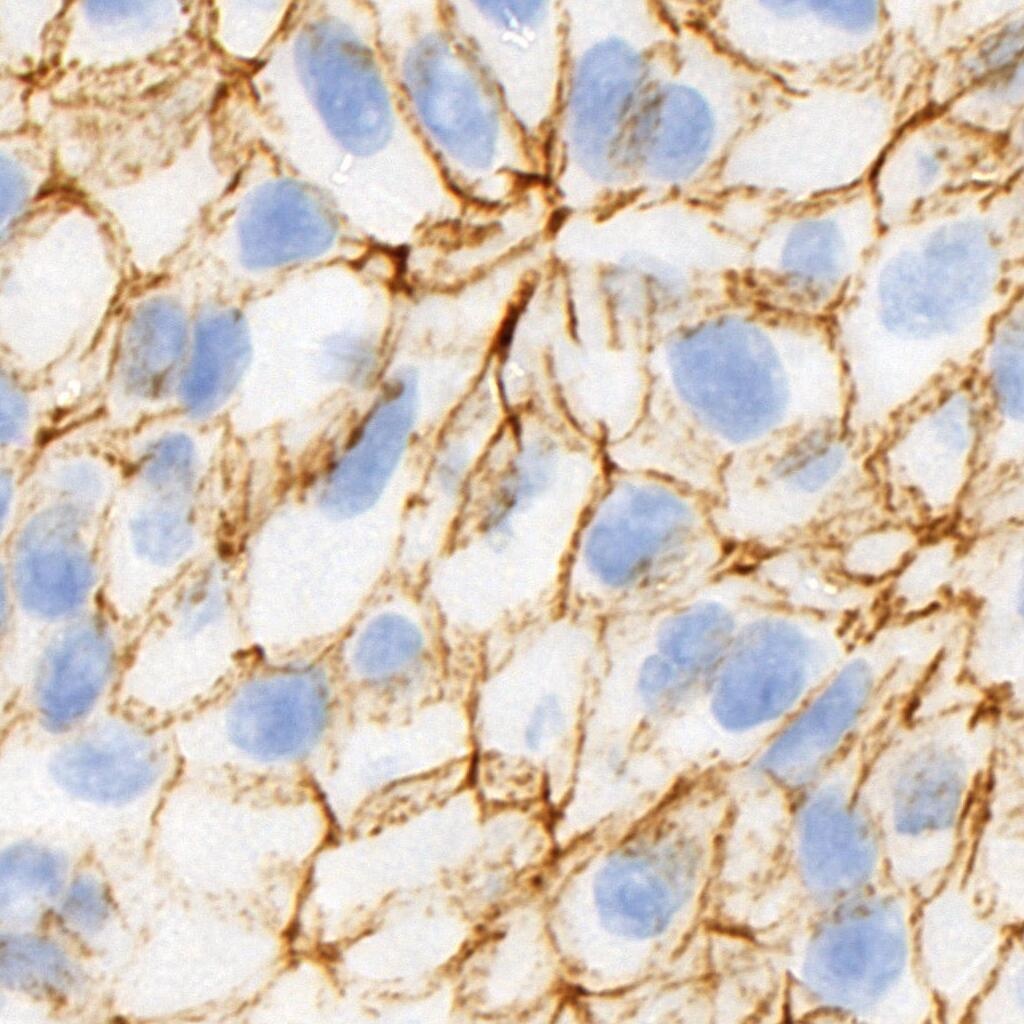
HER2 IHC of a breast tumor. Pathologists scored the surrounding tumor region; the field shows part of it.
HER2 score of the region: 2+
Interpretation: equivocal